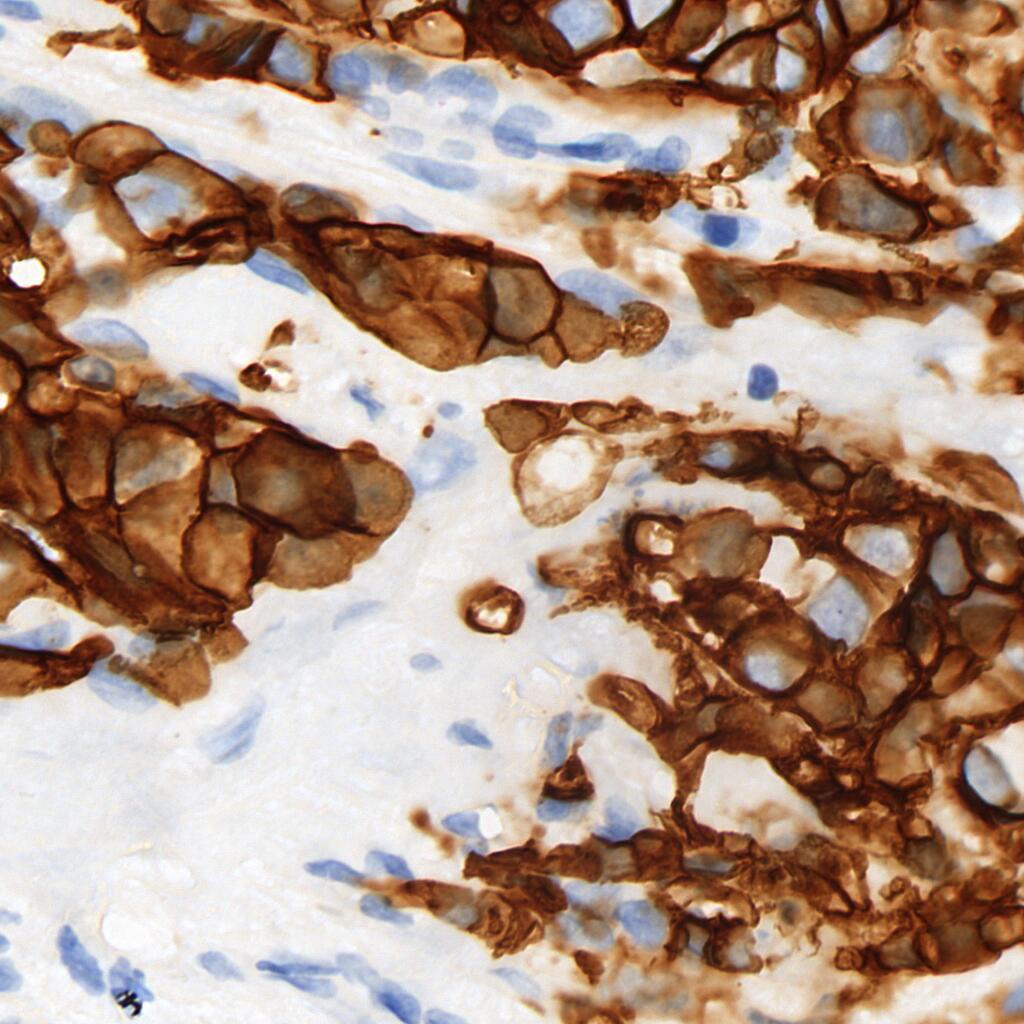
Immunostain for HER2 (ERBB2) on breast carcinoma, high-power view.
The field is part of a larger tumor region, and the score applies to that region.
HER2 score of the region: 3+
Interpretation: positive